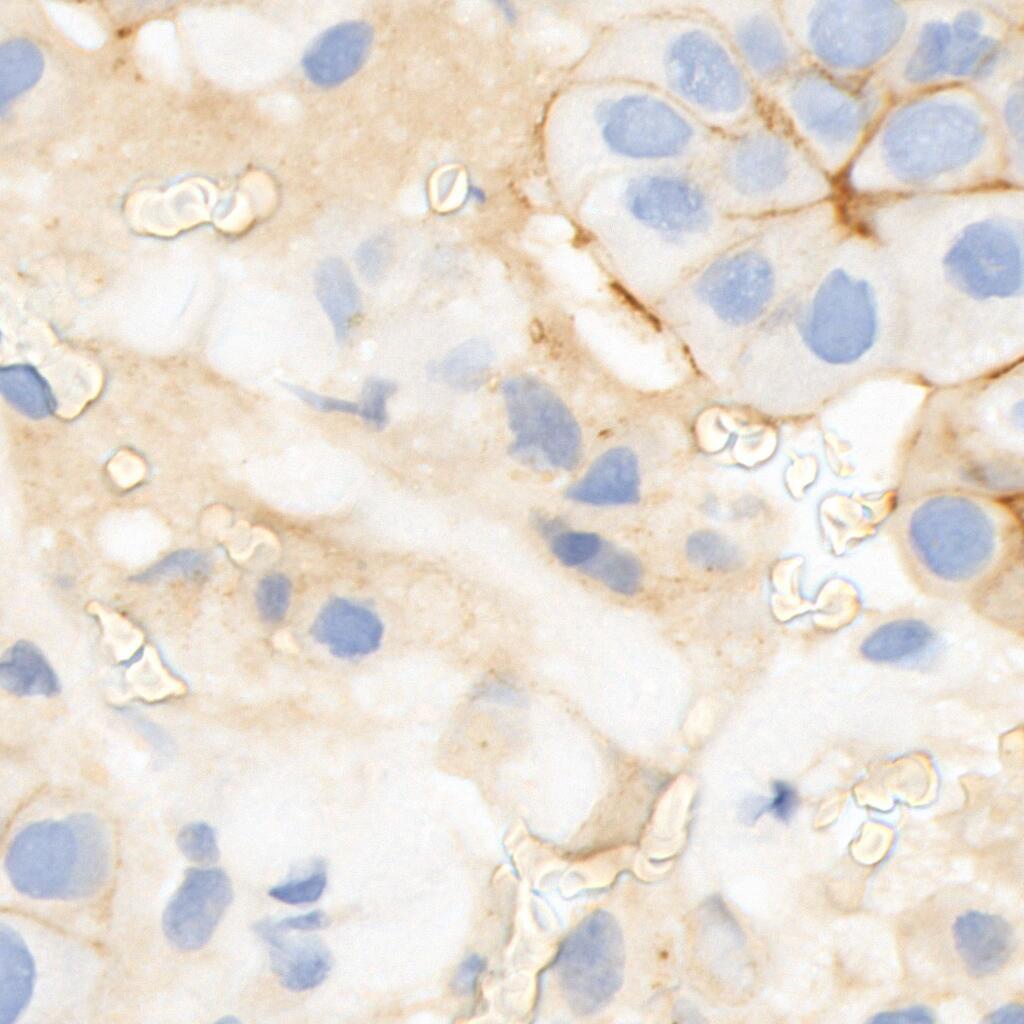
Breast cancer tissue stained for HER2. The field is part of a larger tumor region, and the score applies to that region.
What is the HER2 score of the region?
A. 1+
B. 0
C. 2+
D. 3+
A. 1+